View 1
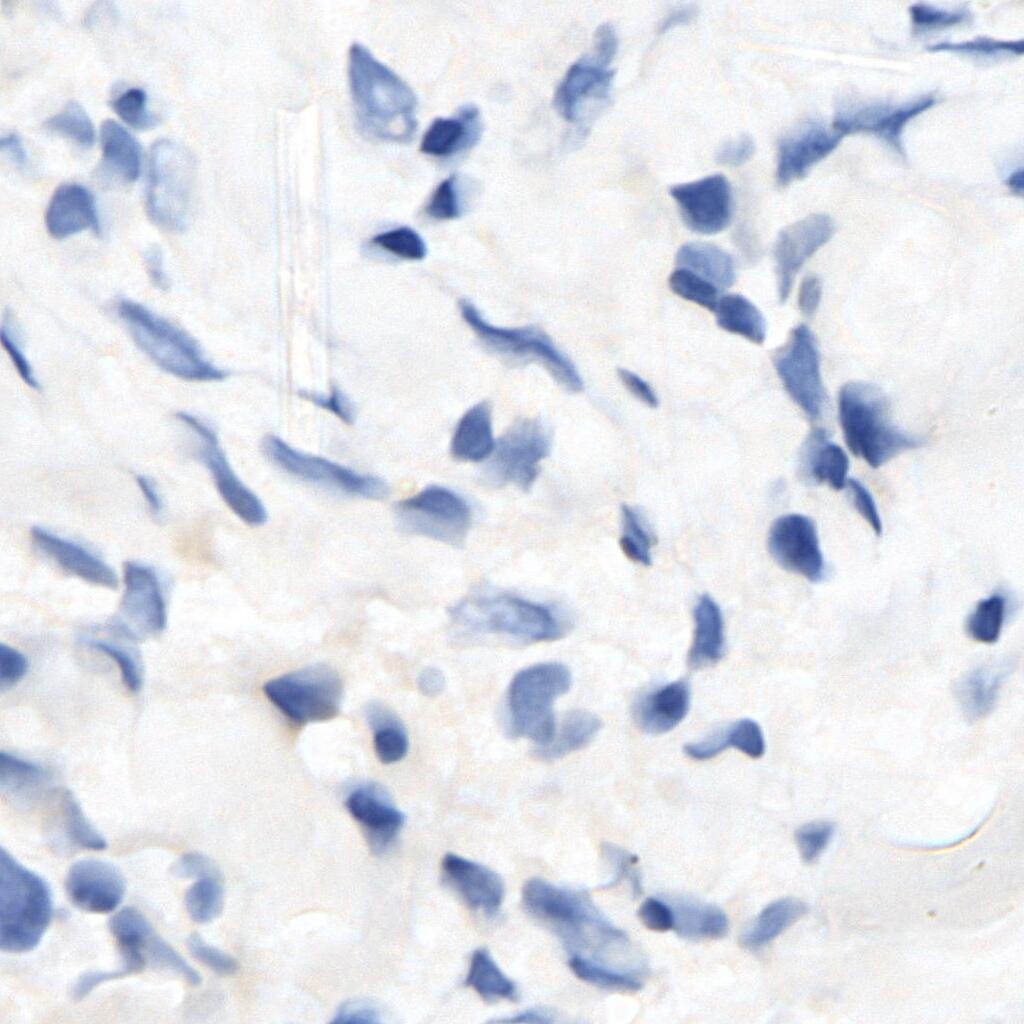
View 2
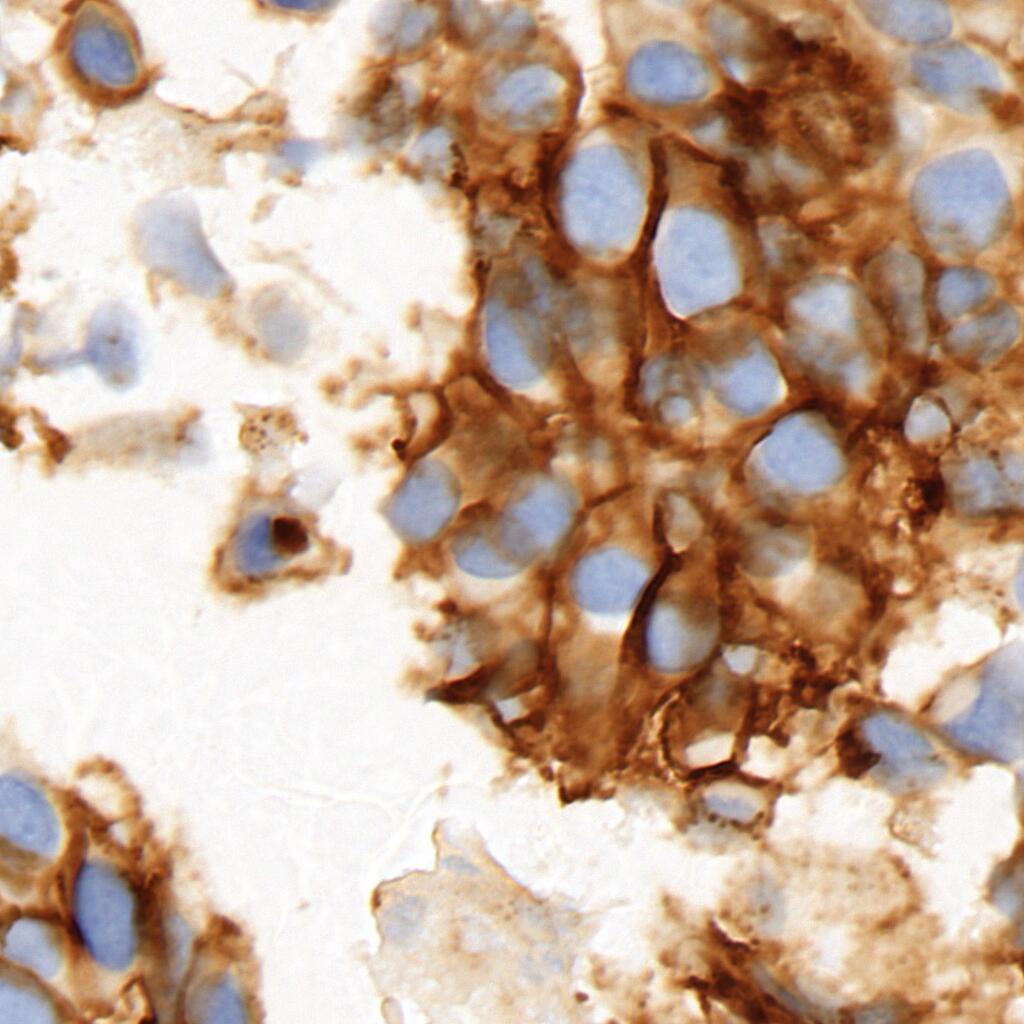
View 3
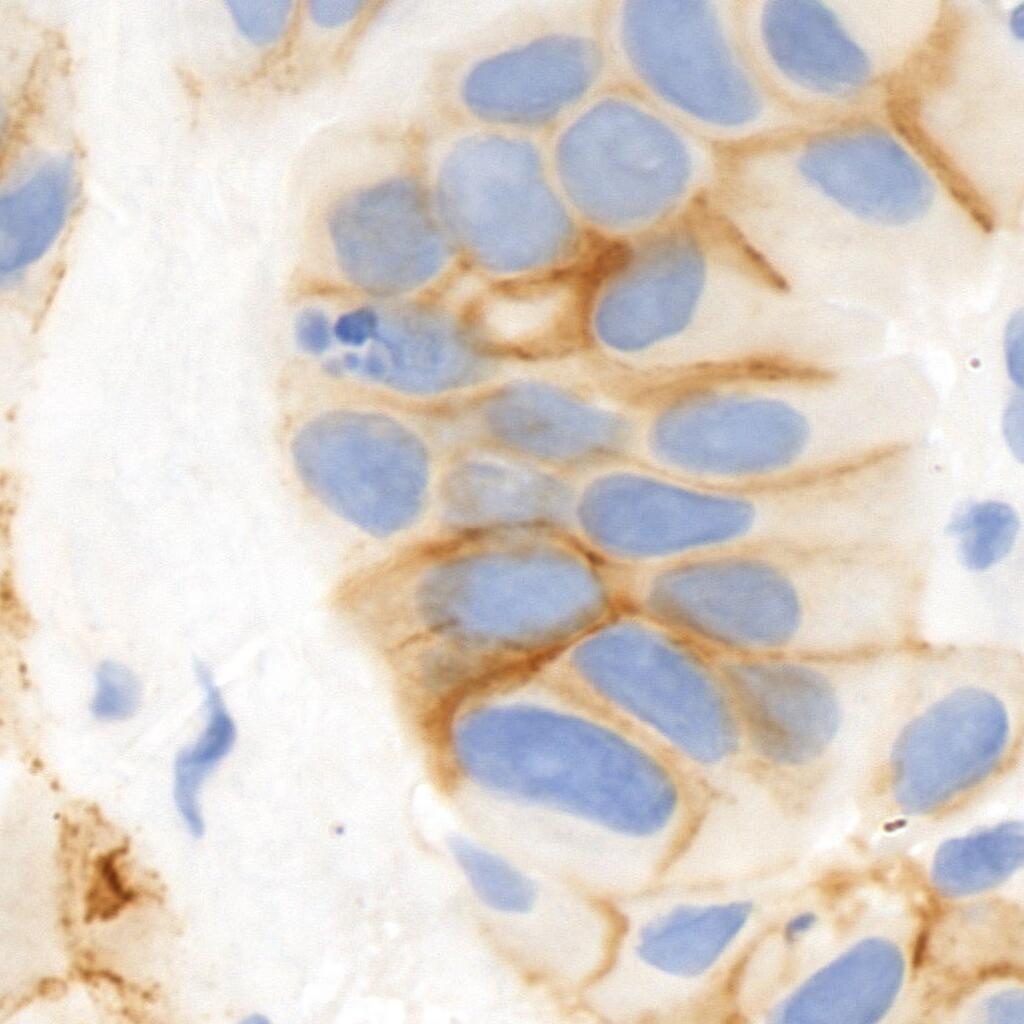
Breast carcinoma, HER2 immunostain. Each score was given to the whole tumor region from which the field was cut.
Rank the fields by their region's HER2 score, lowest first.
View 1 (0), View 3 (2+), View 2 (3+).
View 1: negative.
View 2: positive.
View 3: equivocal.